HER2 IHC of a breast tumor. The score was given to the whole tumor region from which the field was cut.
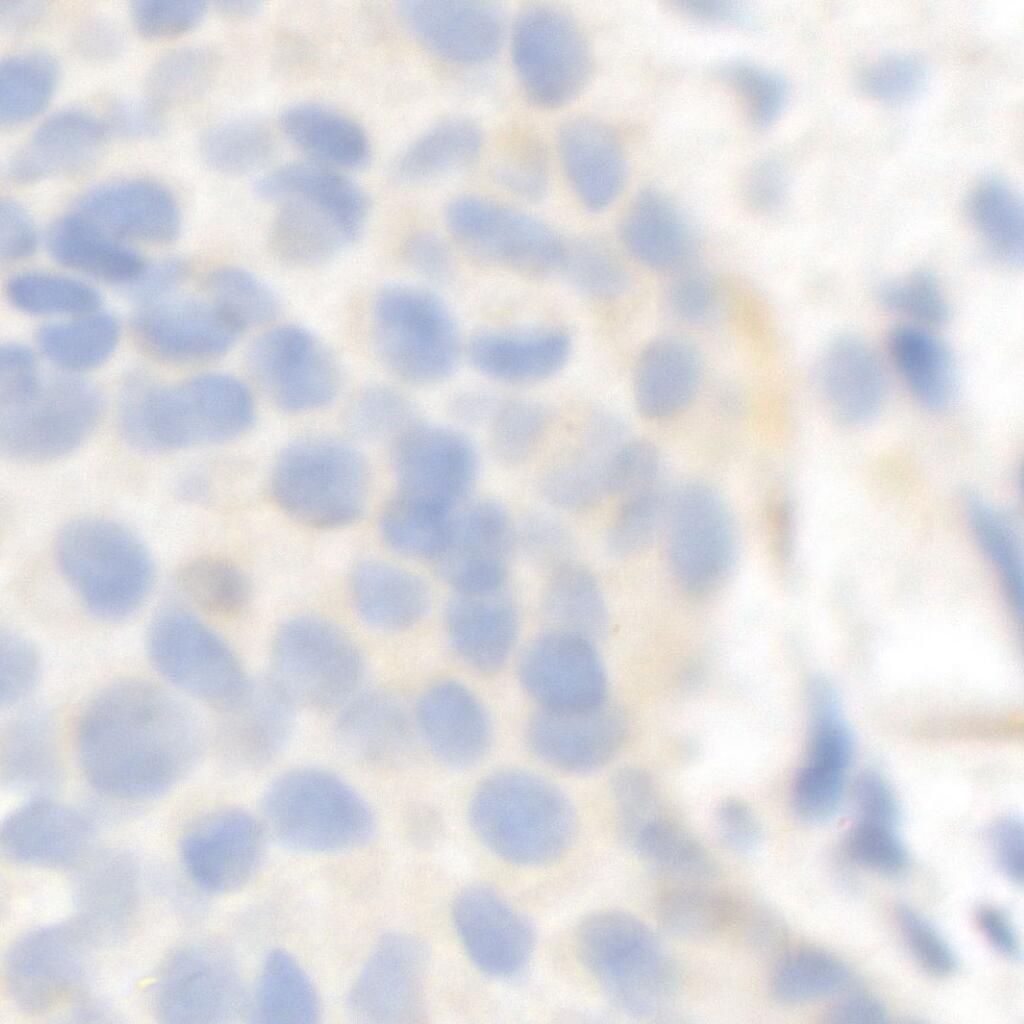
The region scores 0, which is negative.